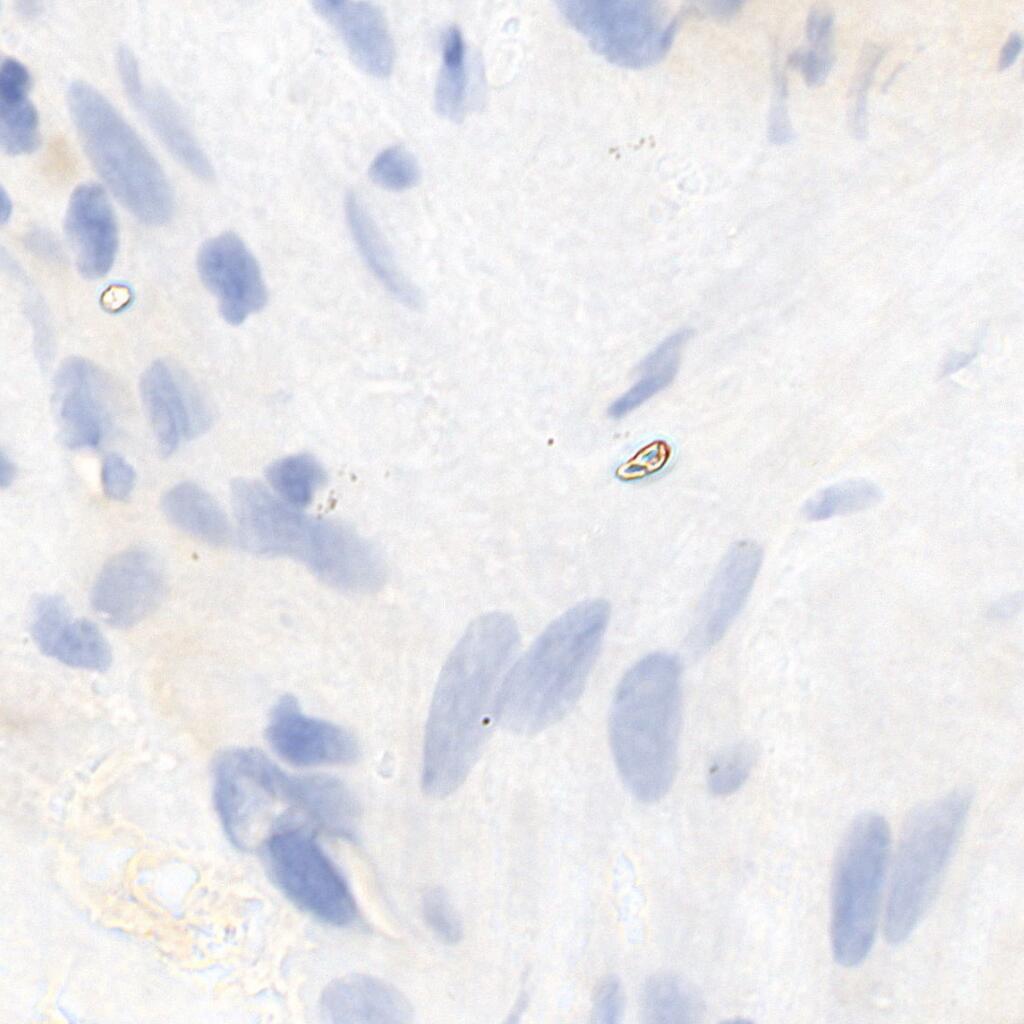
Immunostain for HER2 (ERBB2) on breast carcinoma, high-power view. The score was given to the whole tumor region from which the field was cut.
Region's HER2 IHC score: 0
Interpretation: negative